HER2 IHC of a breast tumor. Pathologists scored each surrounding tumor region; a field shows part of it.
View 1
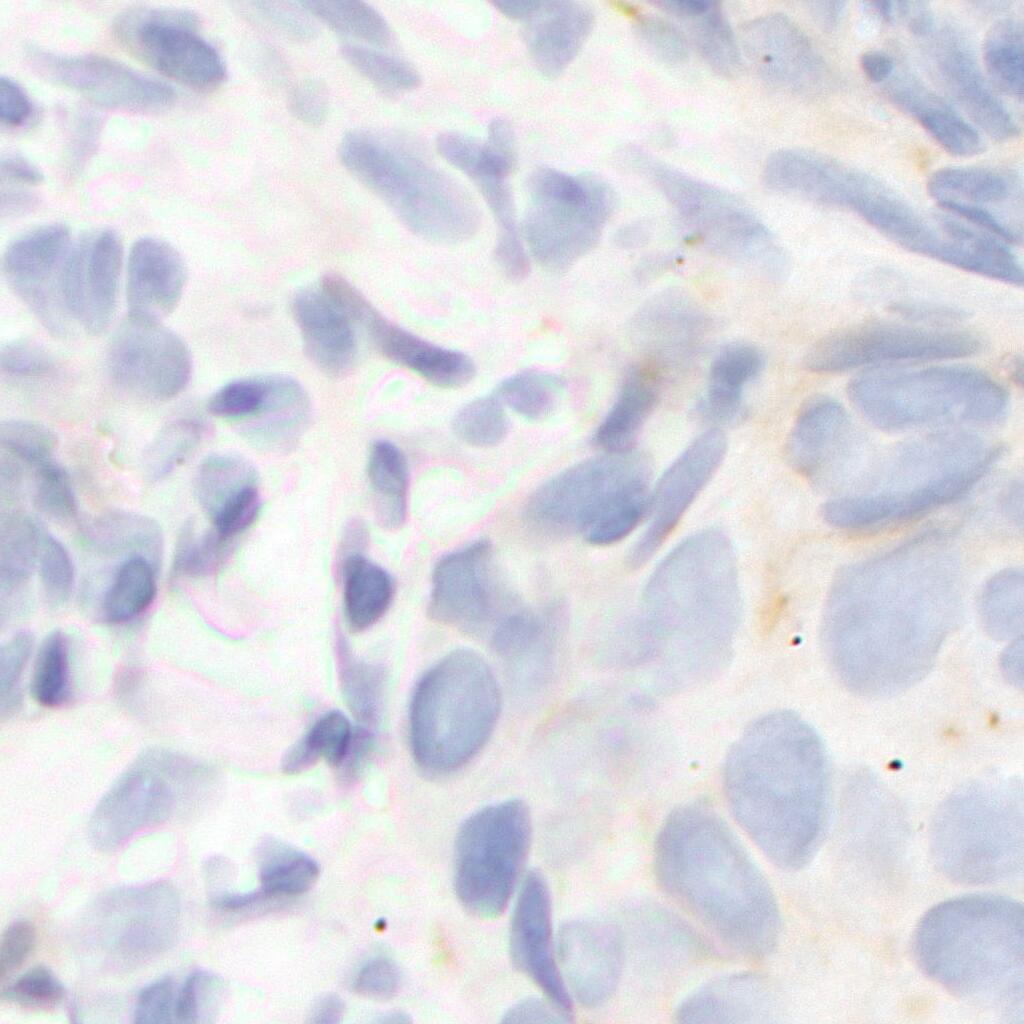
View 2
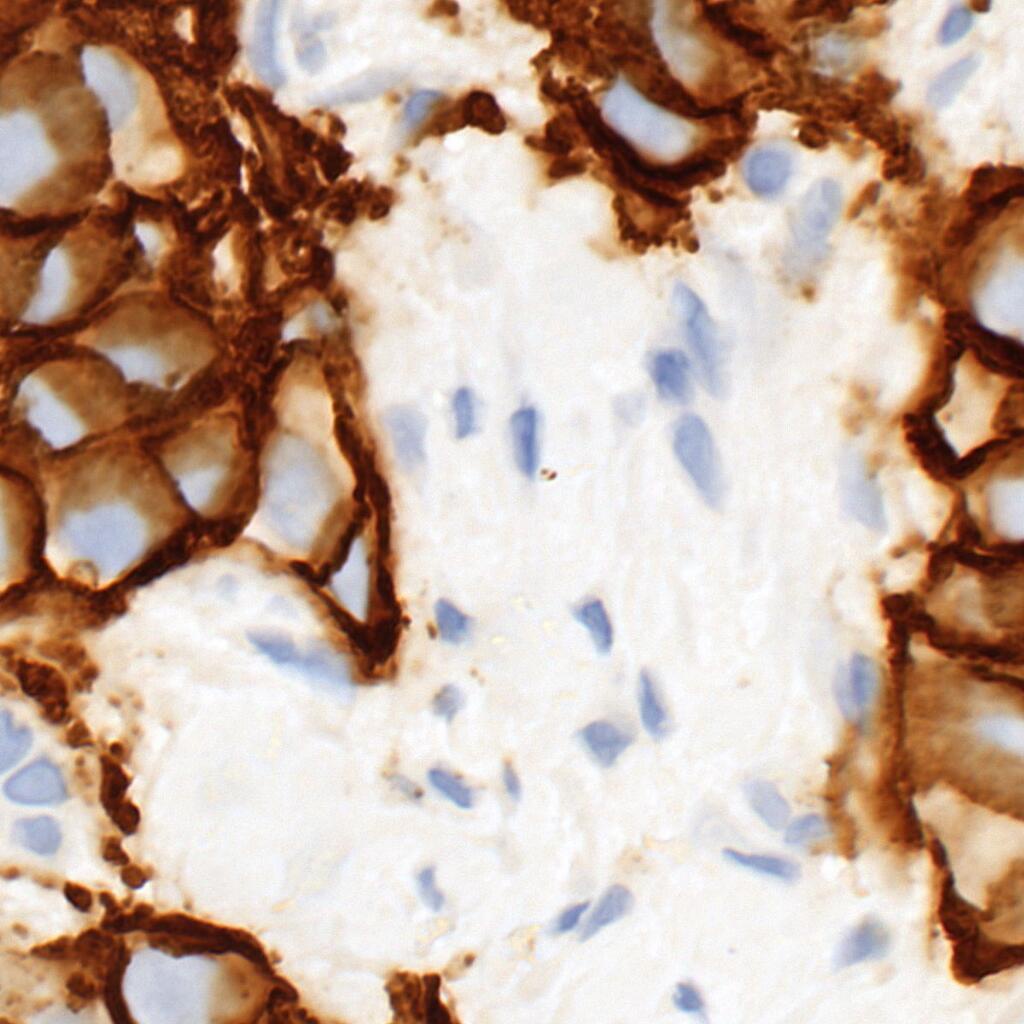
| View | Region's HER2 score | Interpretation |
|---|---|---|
| 1 | 0 | negative |
| 2 | 3+ | positive |